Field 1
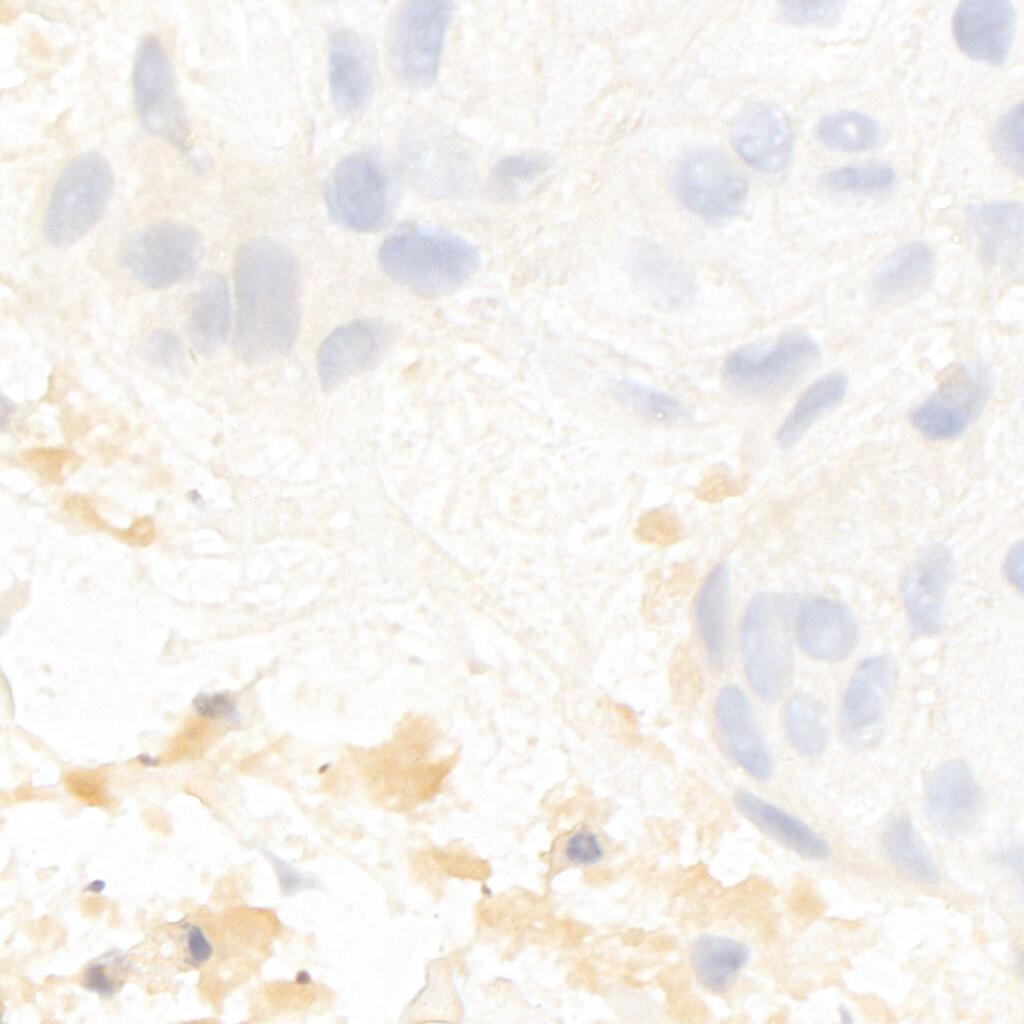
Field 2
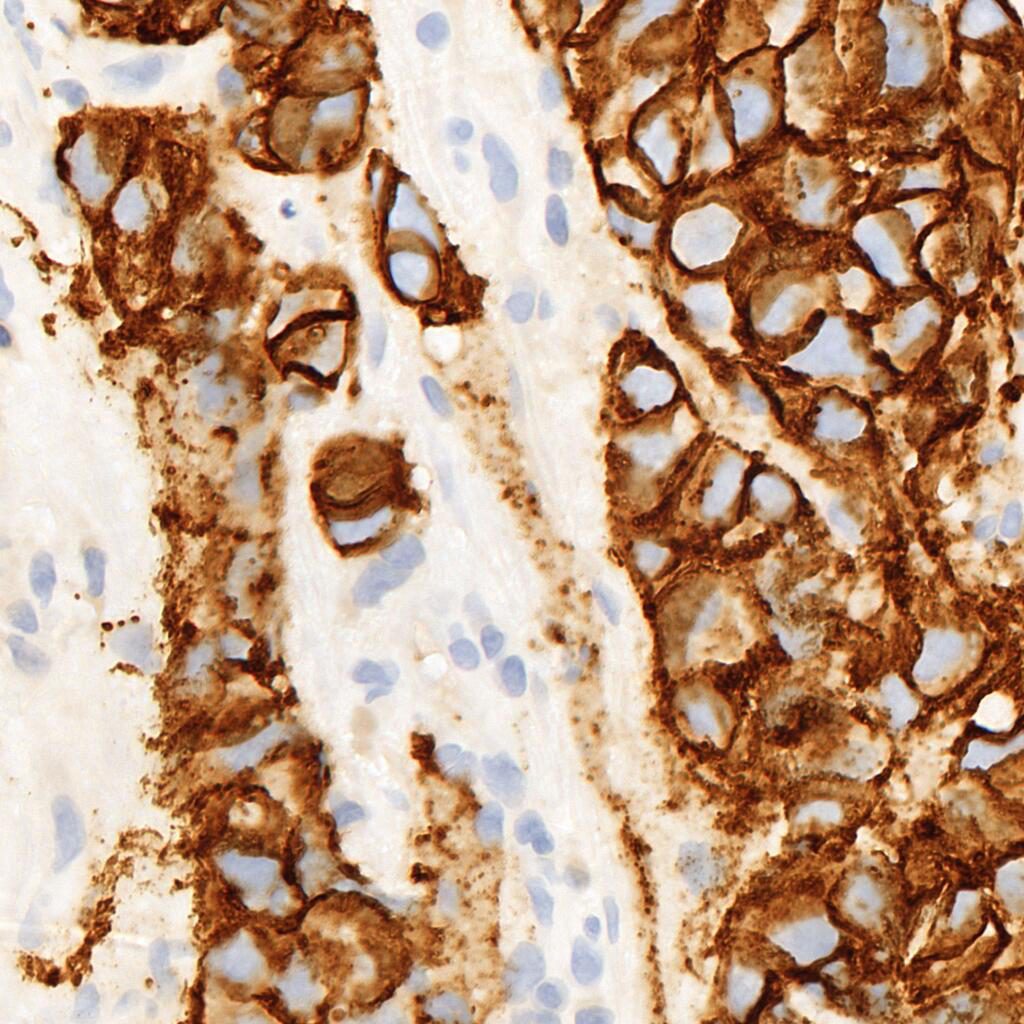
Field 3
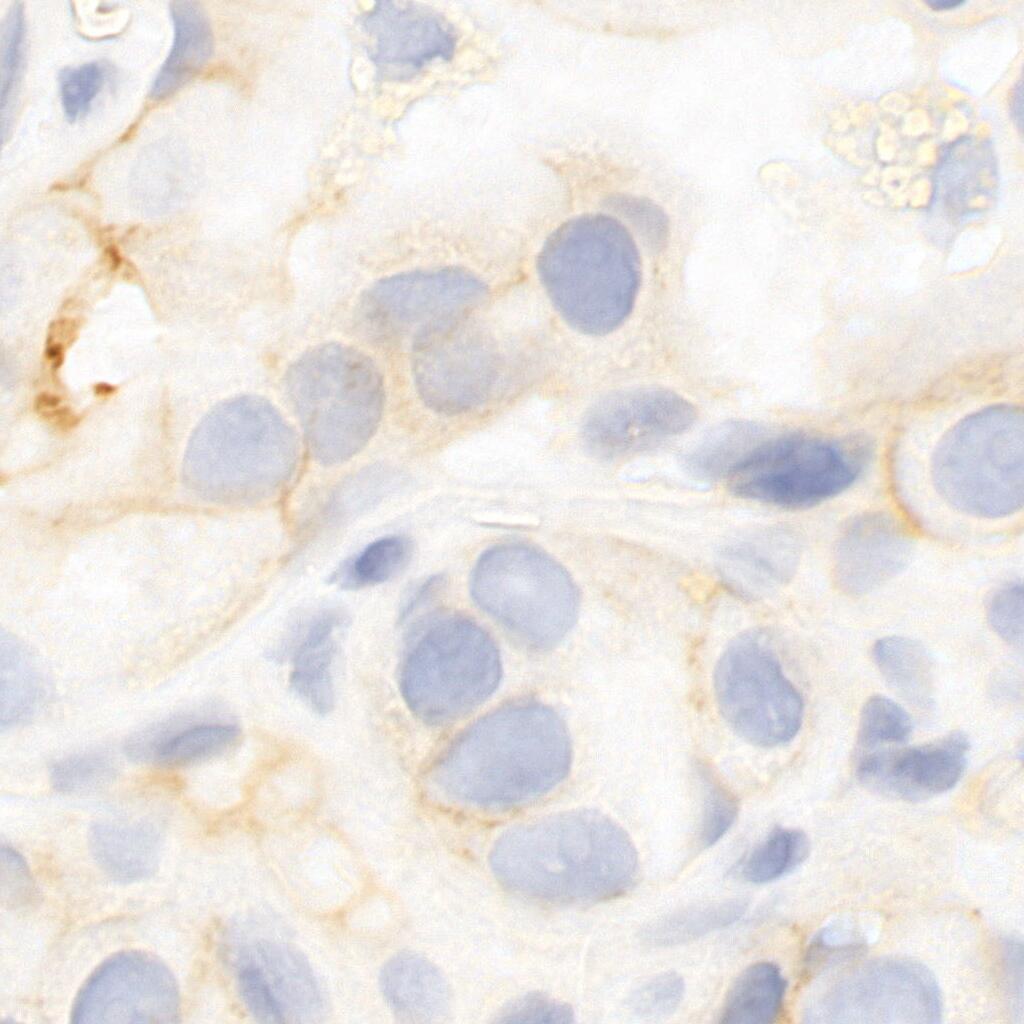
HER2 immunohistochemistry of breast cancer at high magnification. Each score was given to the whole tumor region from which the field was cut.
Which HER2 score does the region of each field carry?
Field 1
Region's HER2 IHC score: 0, negative. A patient's HER2 score is read over the whole tumor, not one field.
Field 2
HER2 score of the region: 3+, positive. This score means strong, complete circumferential membrane staining in more than 10% of tumor cells.
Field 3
IHC score of the tumor region: 1+, negative.